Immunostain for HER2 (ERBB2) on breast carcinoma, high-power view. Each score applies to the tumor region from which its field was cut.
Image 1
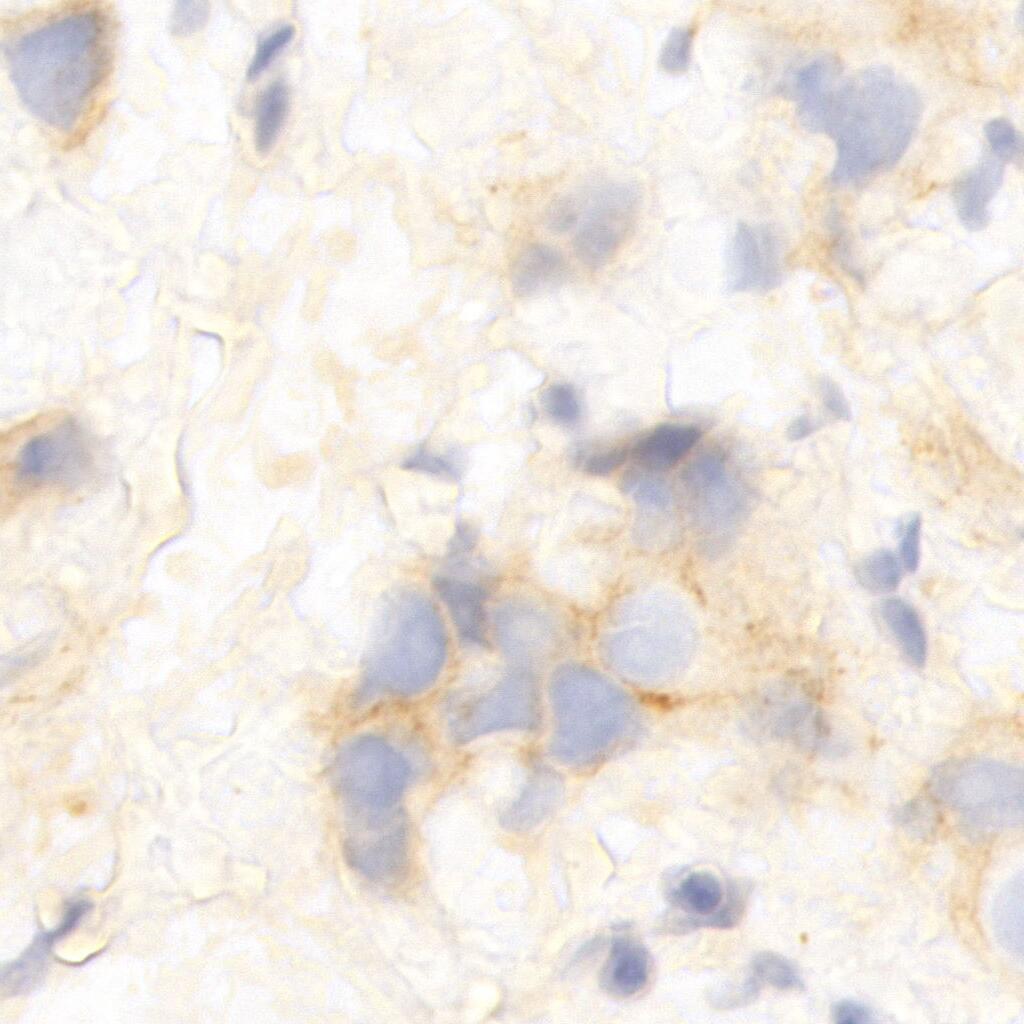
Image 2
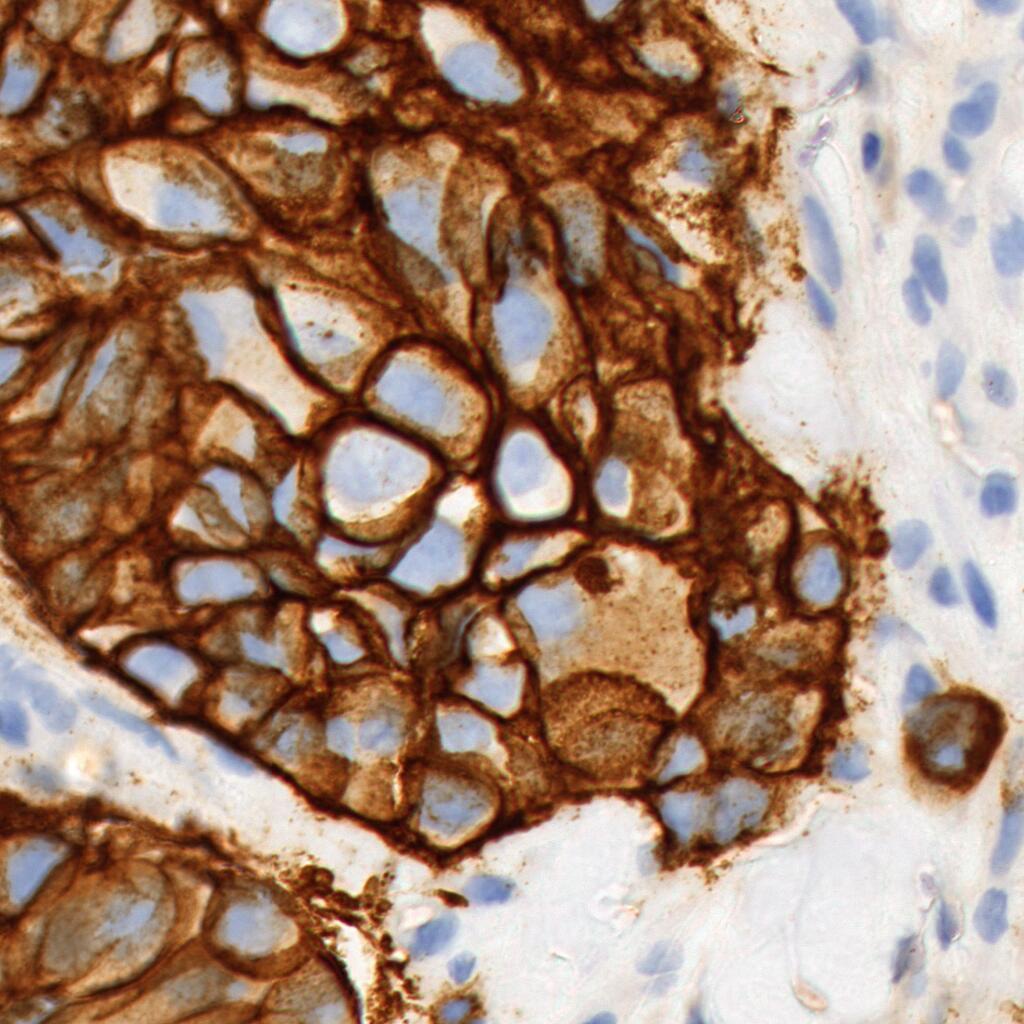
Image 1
The region is negative for HER2 by immunohistochemistry (score 1+). One field does not decide a patient's score, which is read over all tumor cells in the specimen.
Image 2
The region scores 3+, which is positive.